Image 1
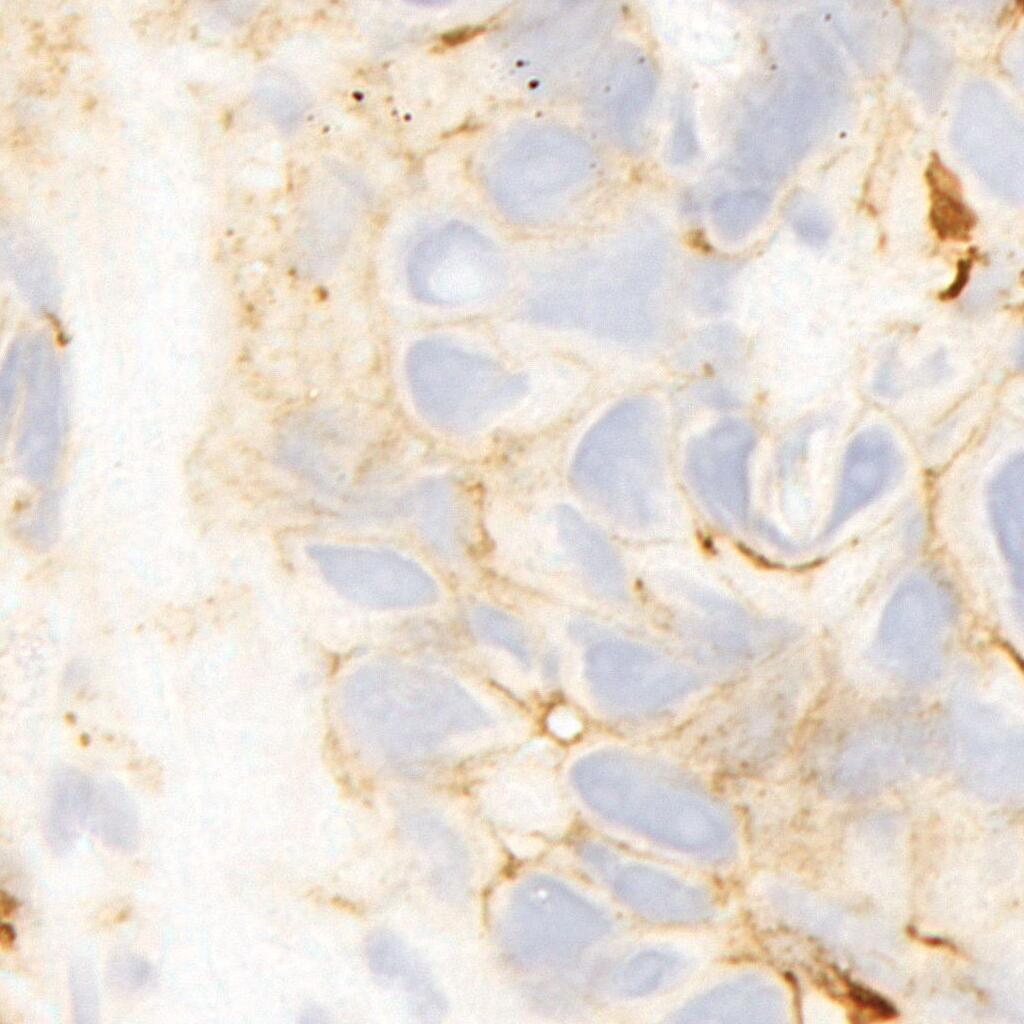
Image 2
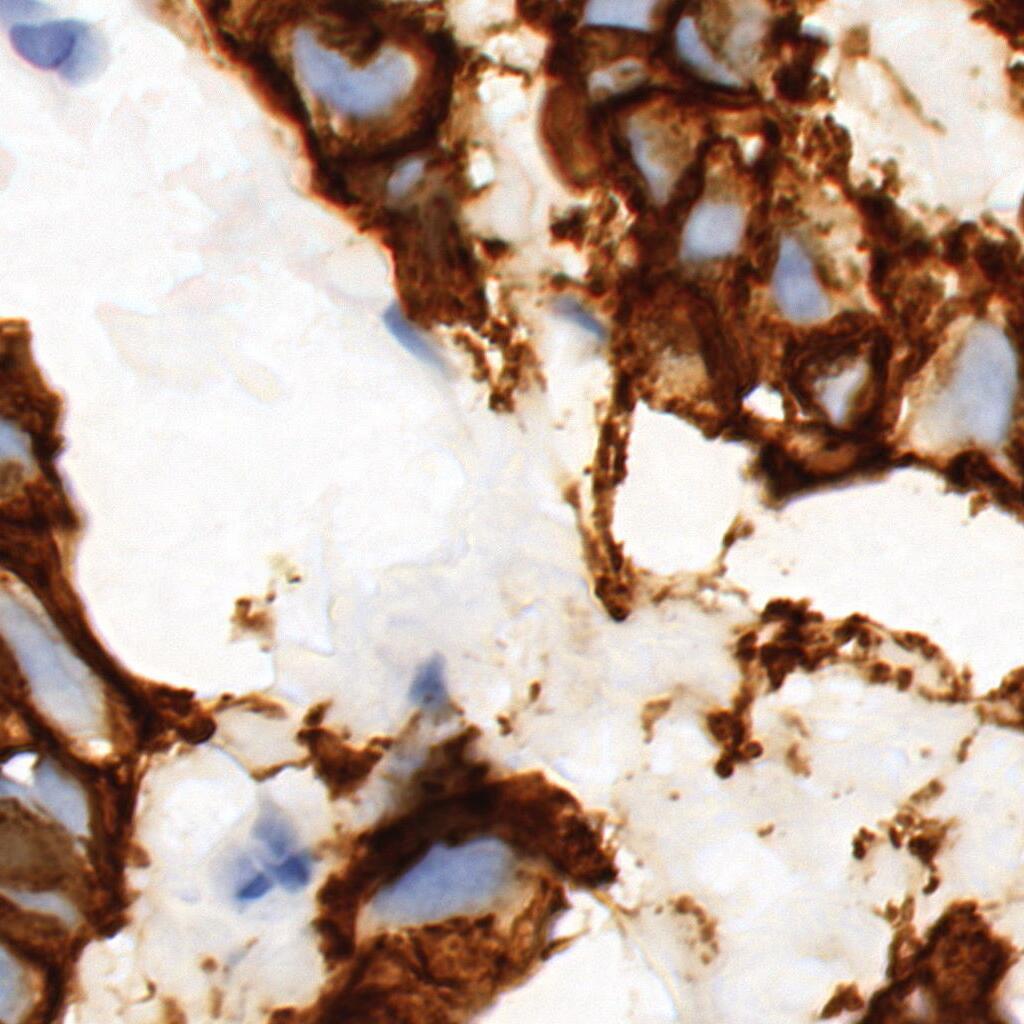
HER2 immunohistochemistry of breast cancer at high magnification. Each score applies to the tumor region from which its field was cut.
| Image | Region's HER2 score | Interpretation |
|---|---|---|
| 1 | 1+ | negative |
| 2 | 3+ | positive |